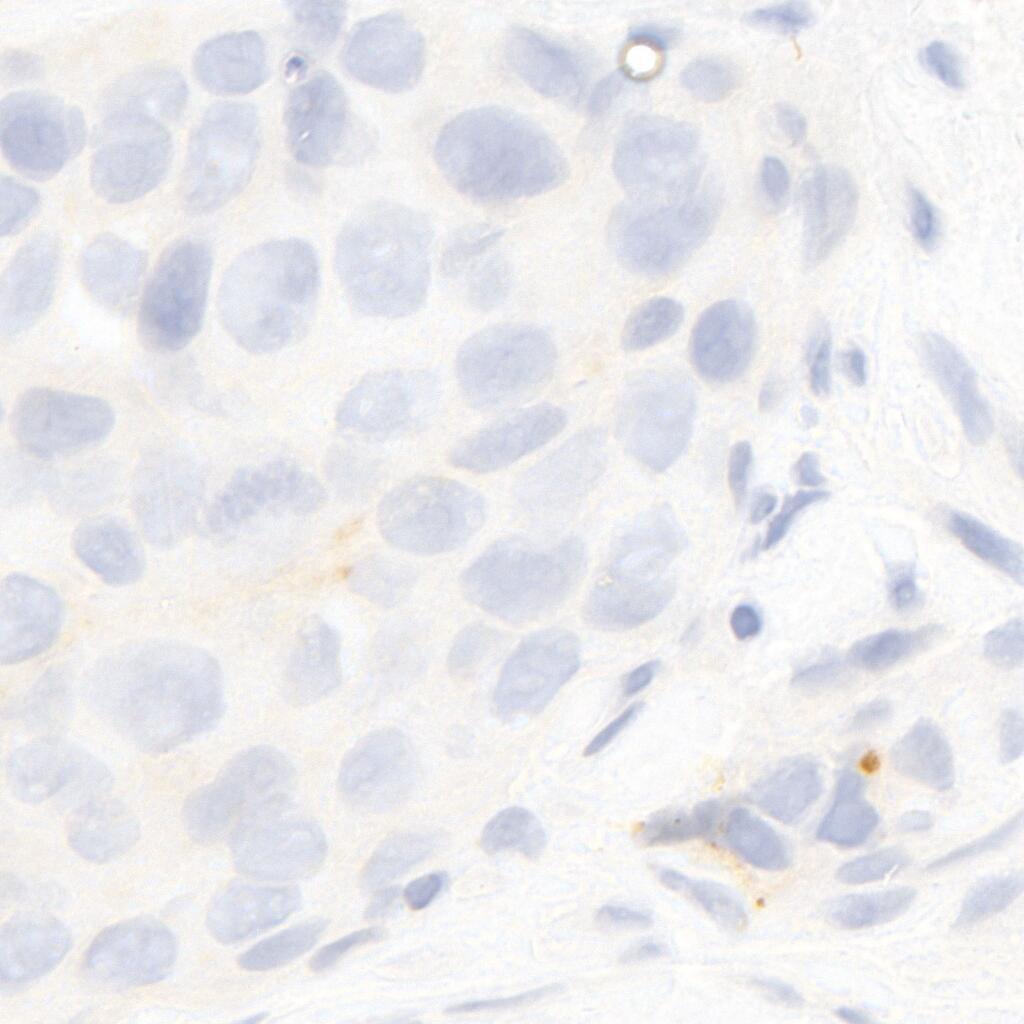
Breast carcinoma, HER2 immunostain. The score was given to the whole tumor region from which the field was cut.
HER2 score of the region: 0
Interpretation: negative